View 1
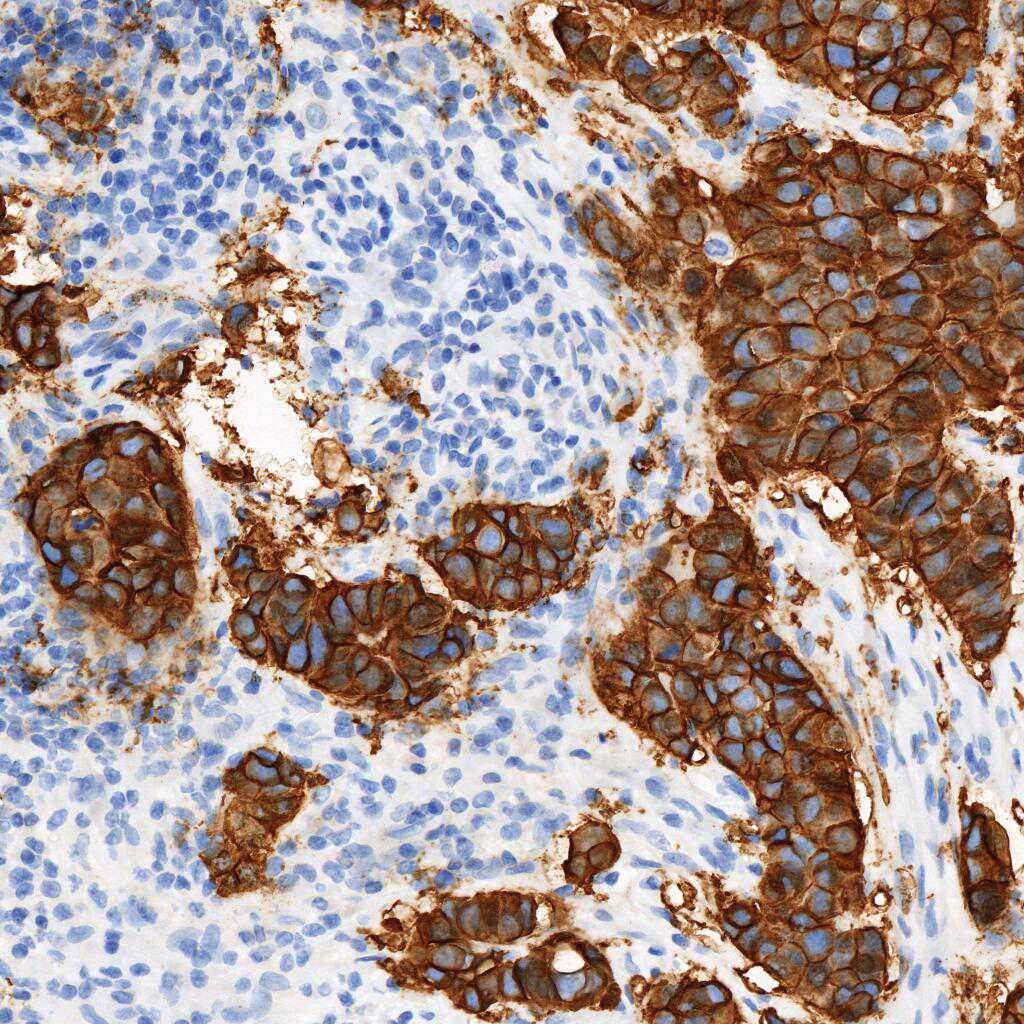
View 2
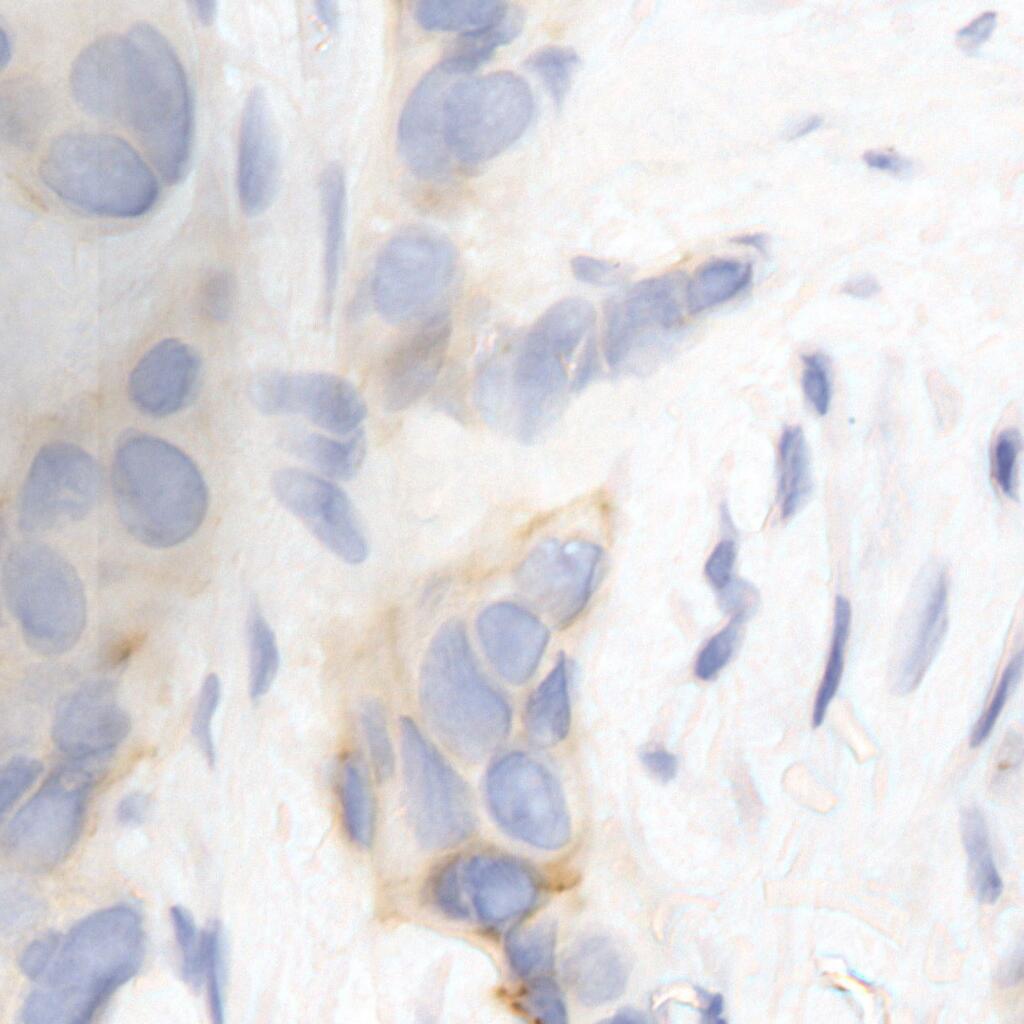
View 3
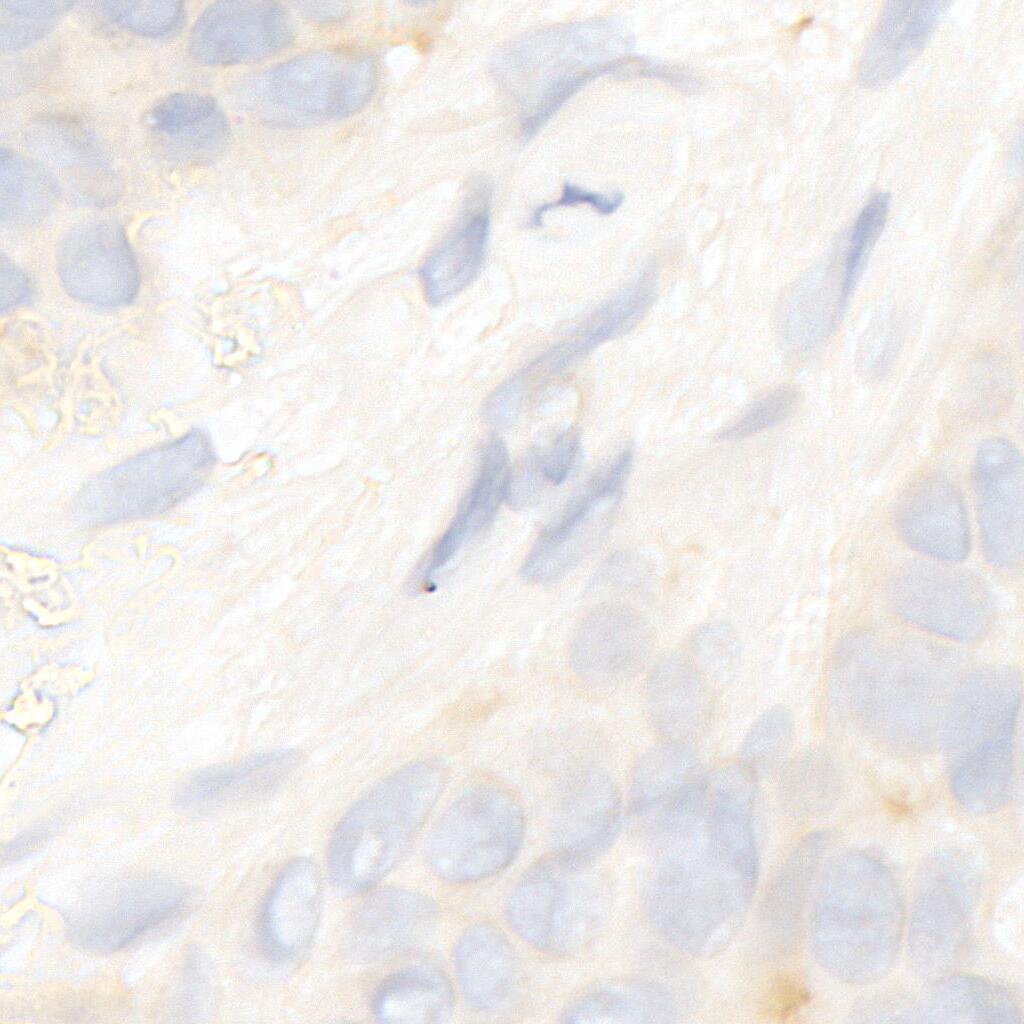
HER2 IHC of a breast tumor.
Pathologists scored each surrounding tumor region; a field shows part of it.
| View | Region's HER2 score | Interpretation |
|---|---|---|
| 1 | 3+ | positive |
| 2 | 1+ | negative |
| 3 | 0 | negative |